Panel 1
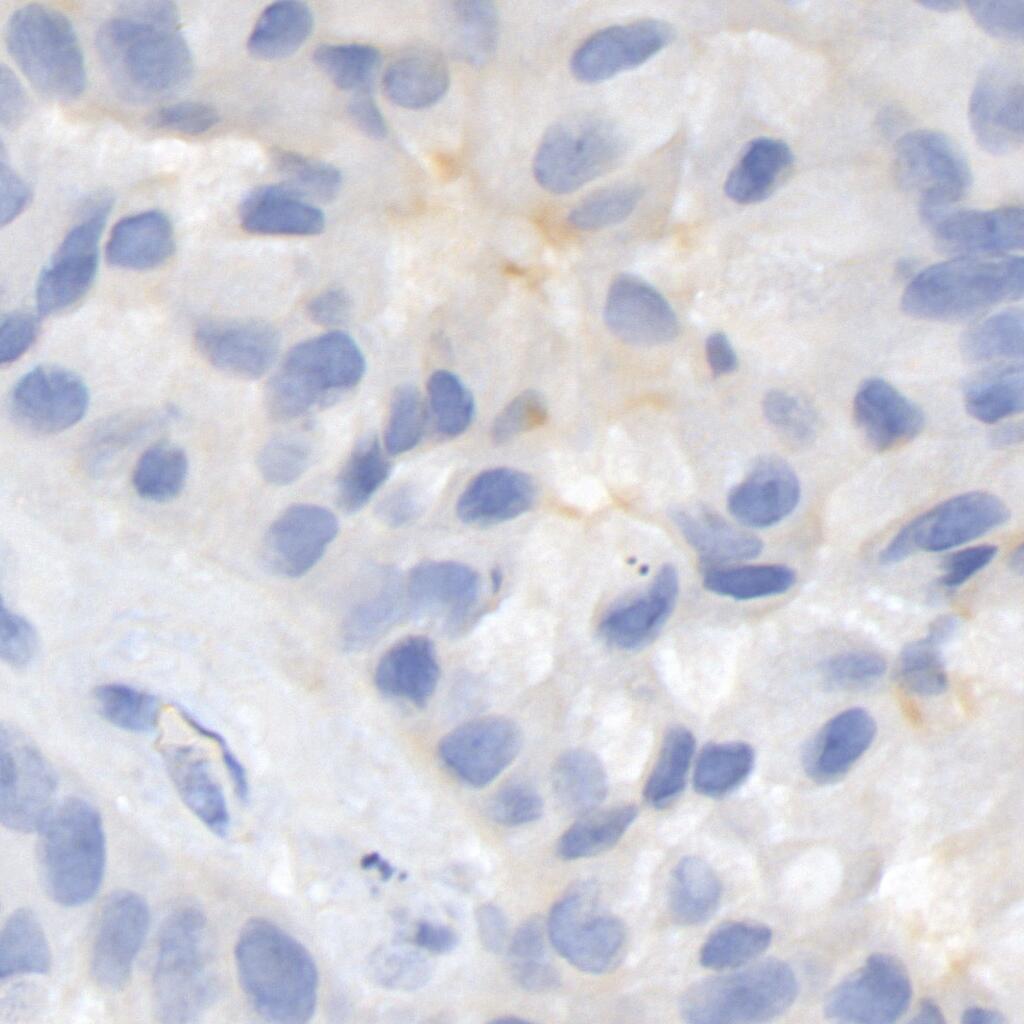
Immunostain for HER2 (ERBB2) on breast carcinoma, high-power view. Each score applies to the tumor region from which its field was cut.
HER2 score of the region: 0 (negative).
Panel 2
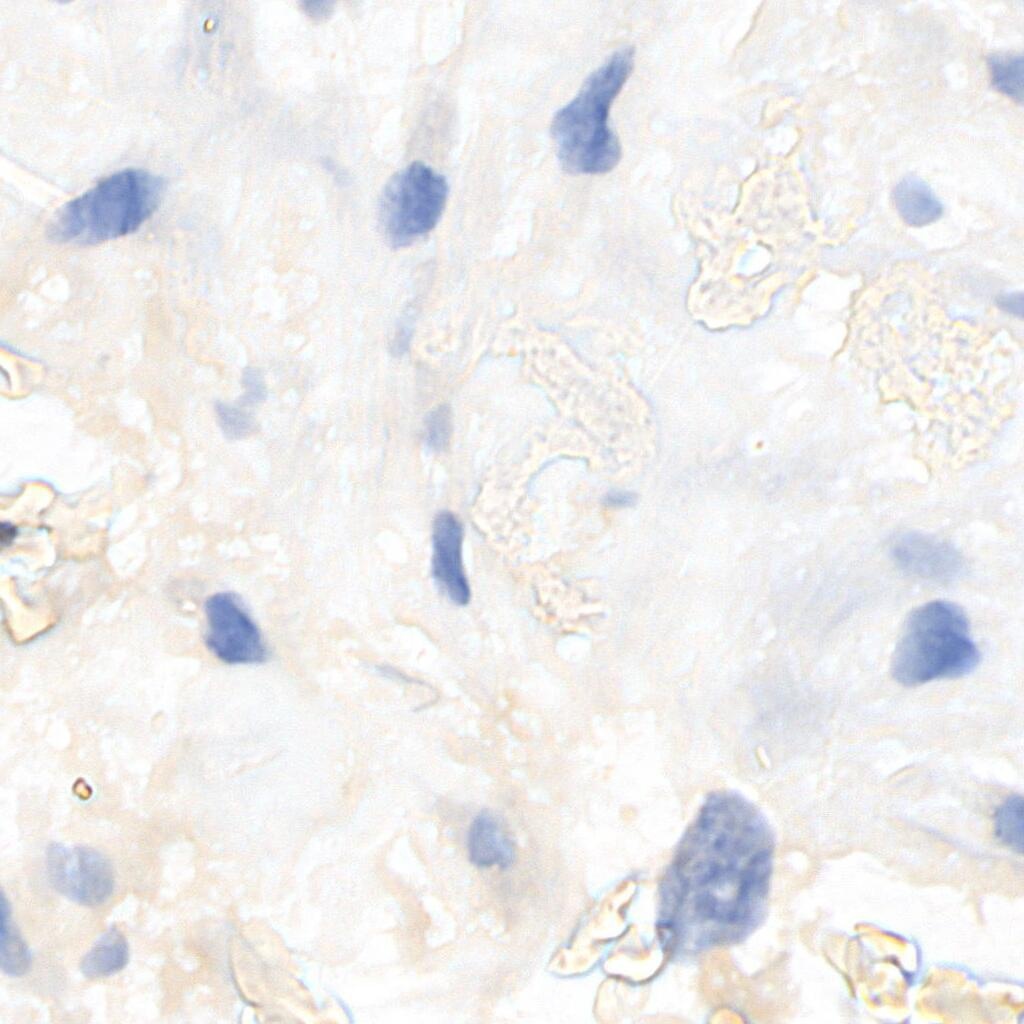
IHC score of the tumor region: 0 (negative).
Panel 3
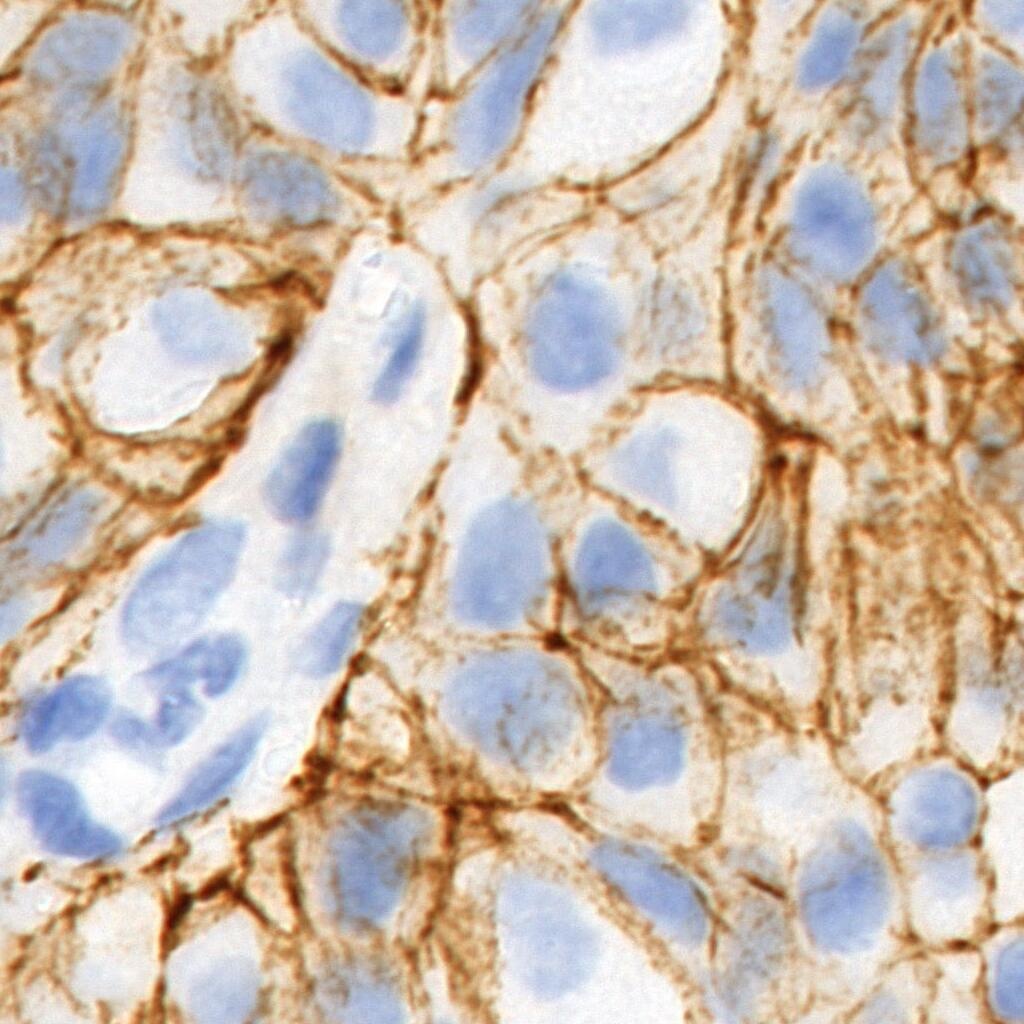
Region's HER2 IHC score: 2+, equivocal.